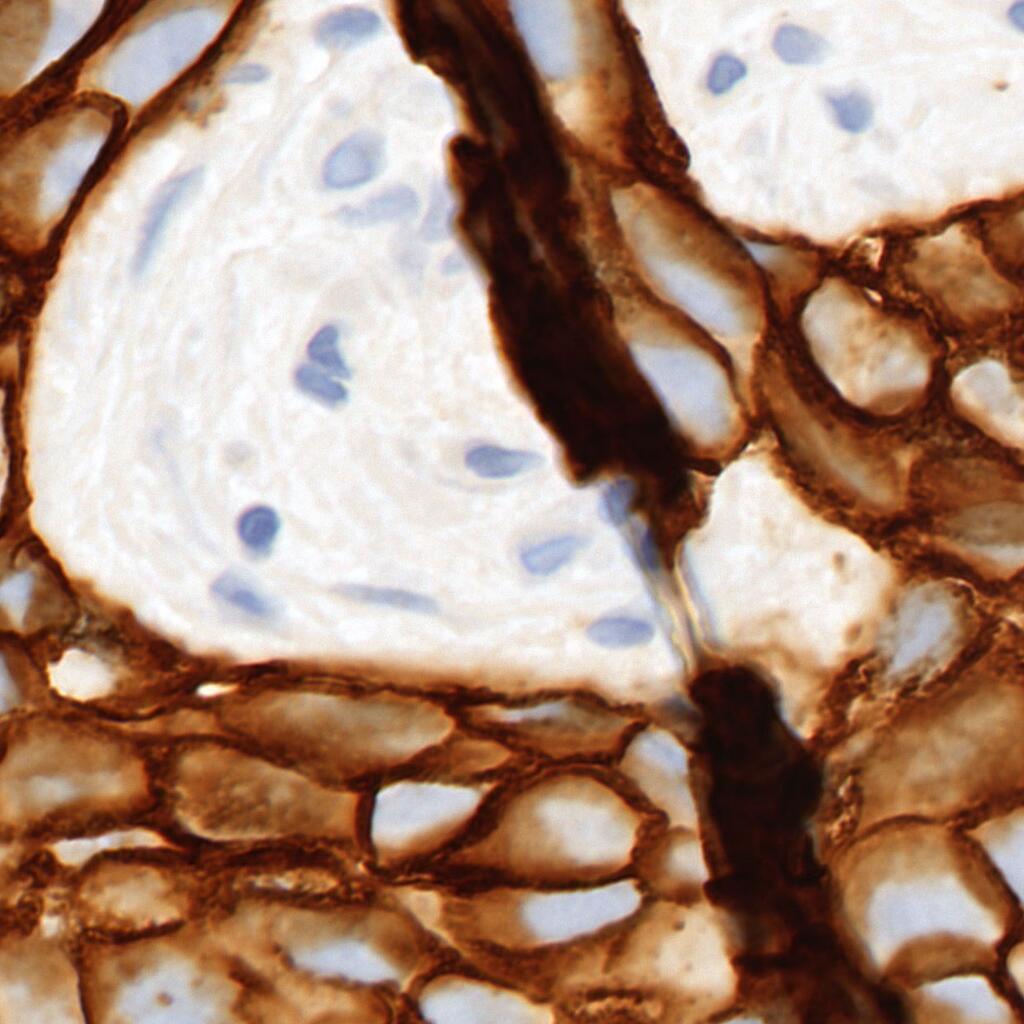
HER2 IHC of a breast tumor.
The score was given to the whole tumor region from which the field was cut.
HER2 score of the region: 3+
Interpretation: positive